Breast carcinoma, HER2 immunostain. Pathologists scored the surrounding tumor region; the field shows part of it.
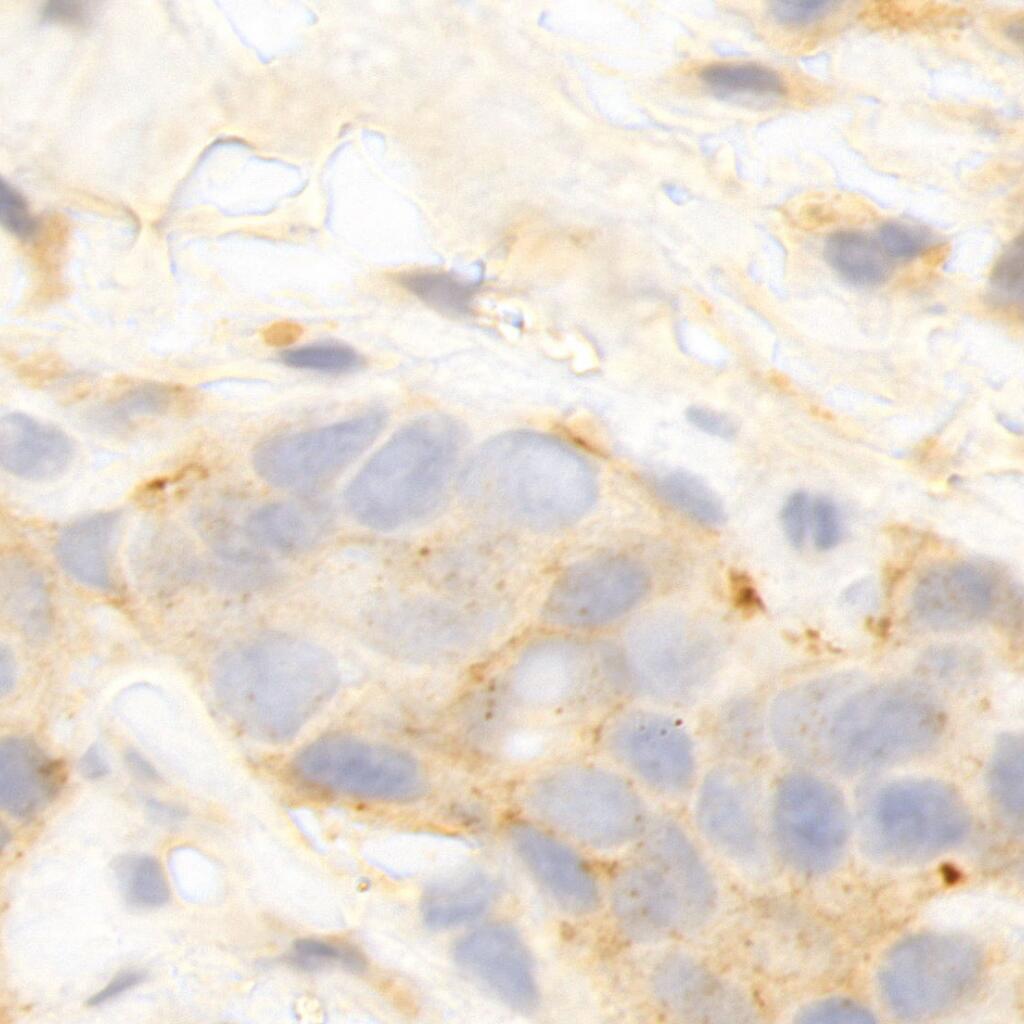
{"region_her2_ihc_score": "1+", "interpretation": "negative"}